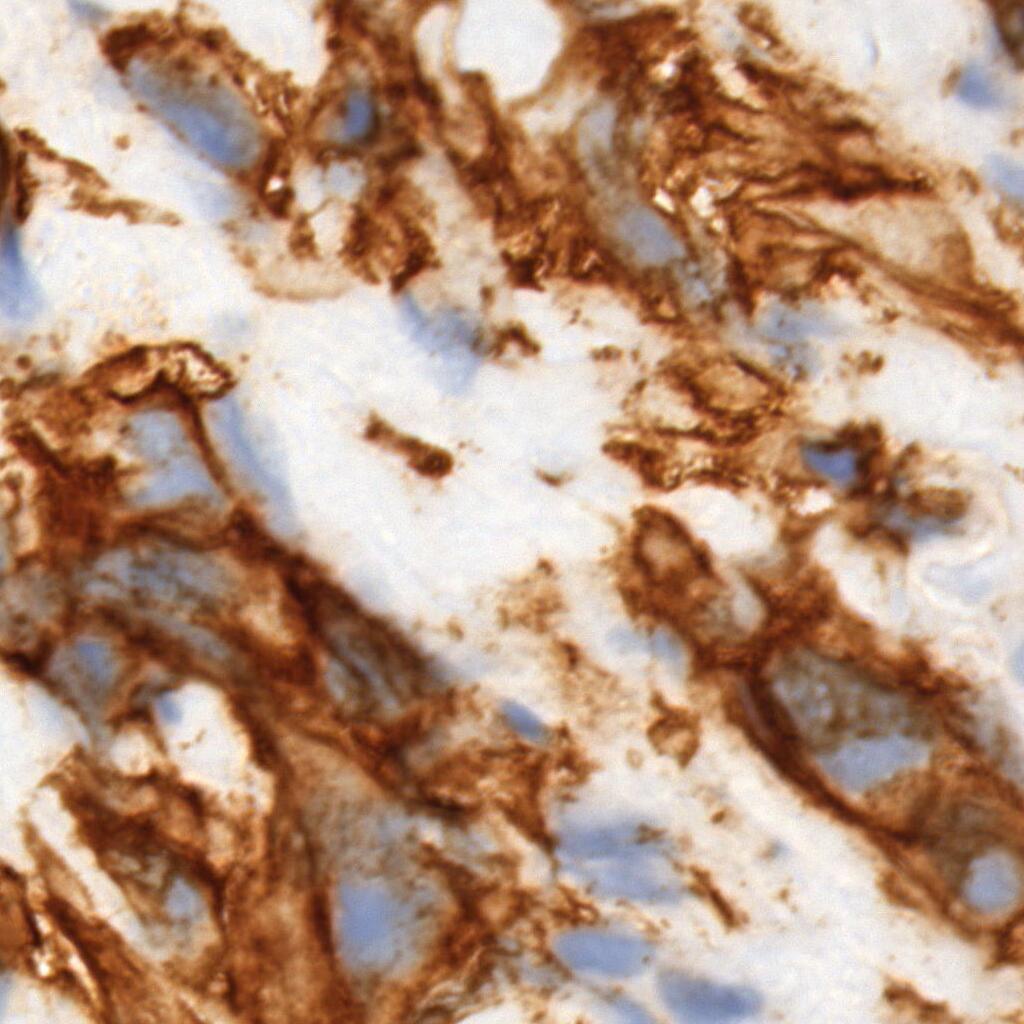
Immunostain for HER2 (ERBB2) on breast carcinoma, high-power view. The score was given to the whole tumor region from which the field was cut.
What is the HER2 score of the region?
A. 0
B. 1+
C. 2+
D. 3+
D. 3+